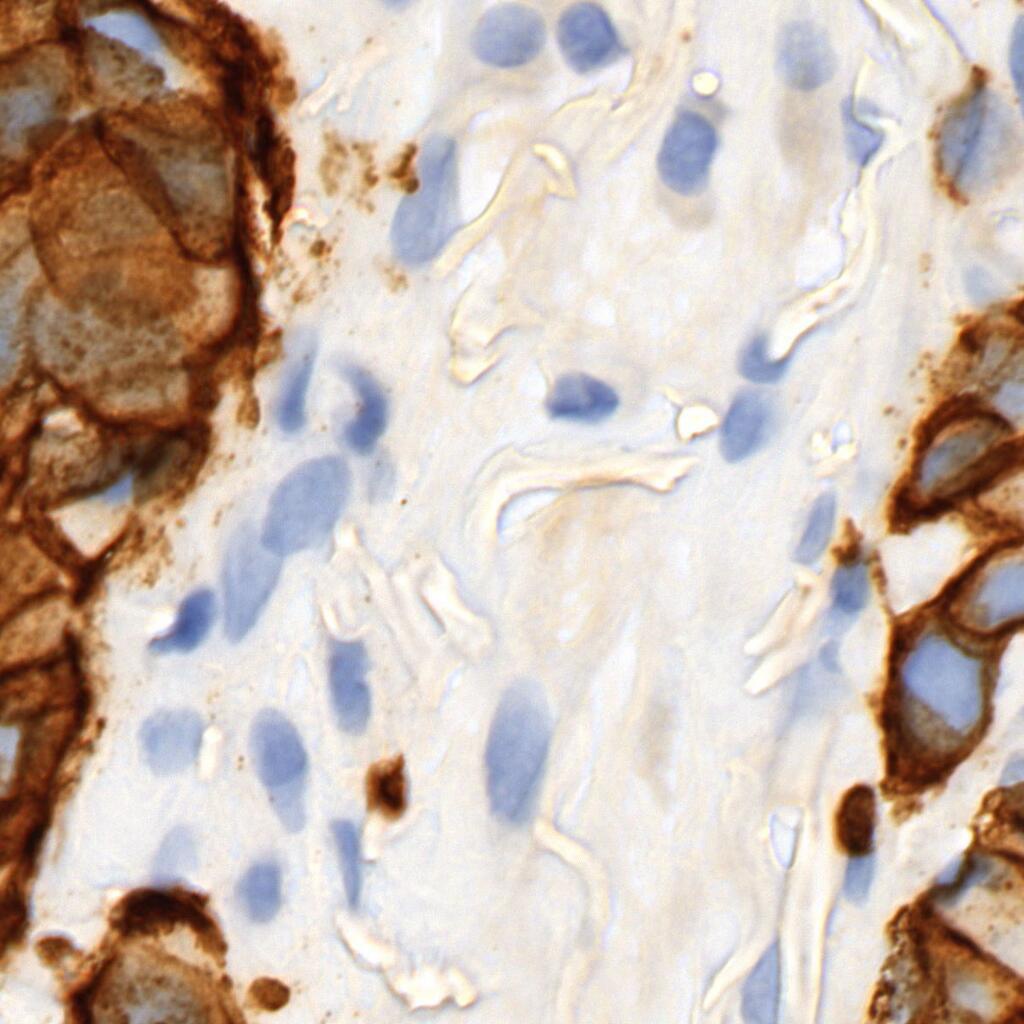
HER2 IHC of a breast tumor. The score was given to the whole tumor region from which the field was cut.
Region's HER2 IHC score: 3+
Interpretation: positive